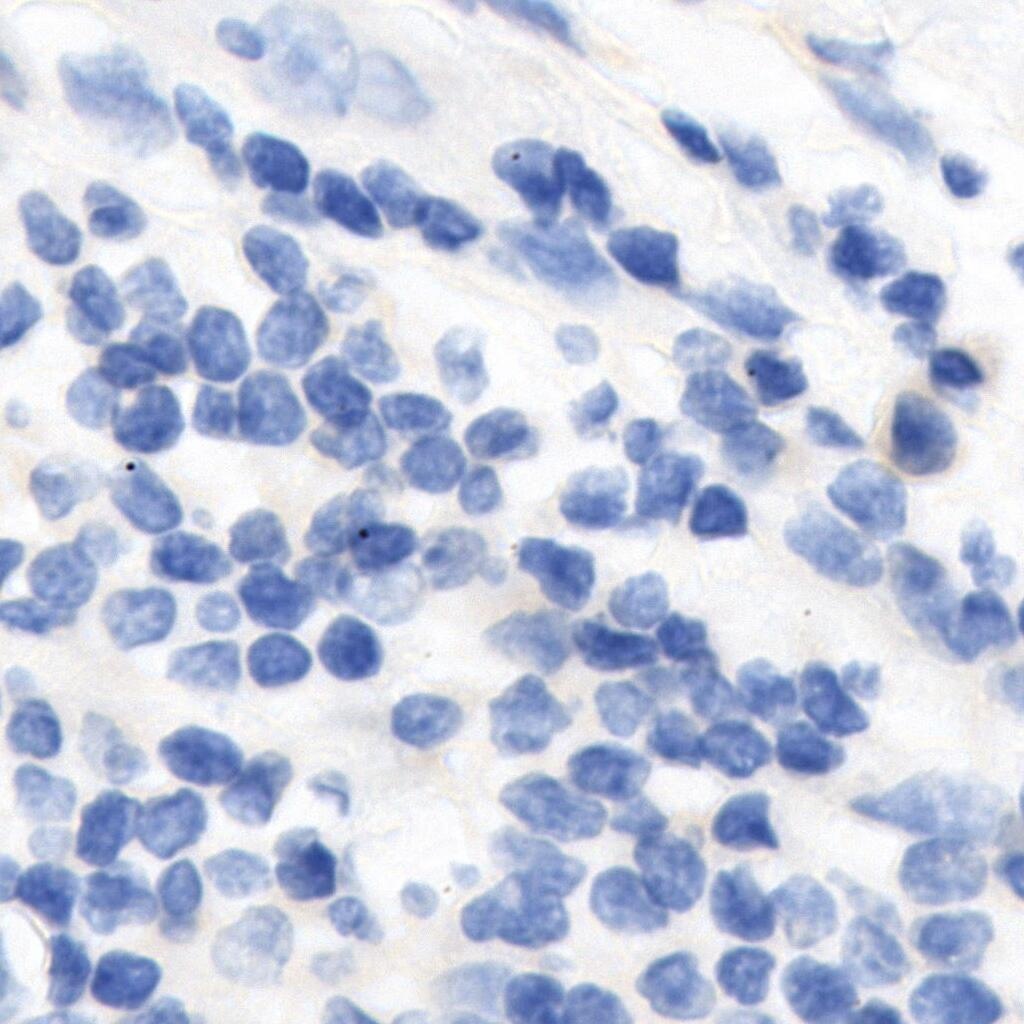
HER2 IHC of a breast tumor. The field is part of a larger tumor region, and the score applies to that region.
The region scores 0, which is negative.